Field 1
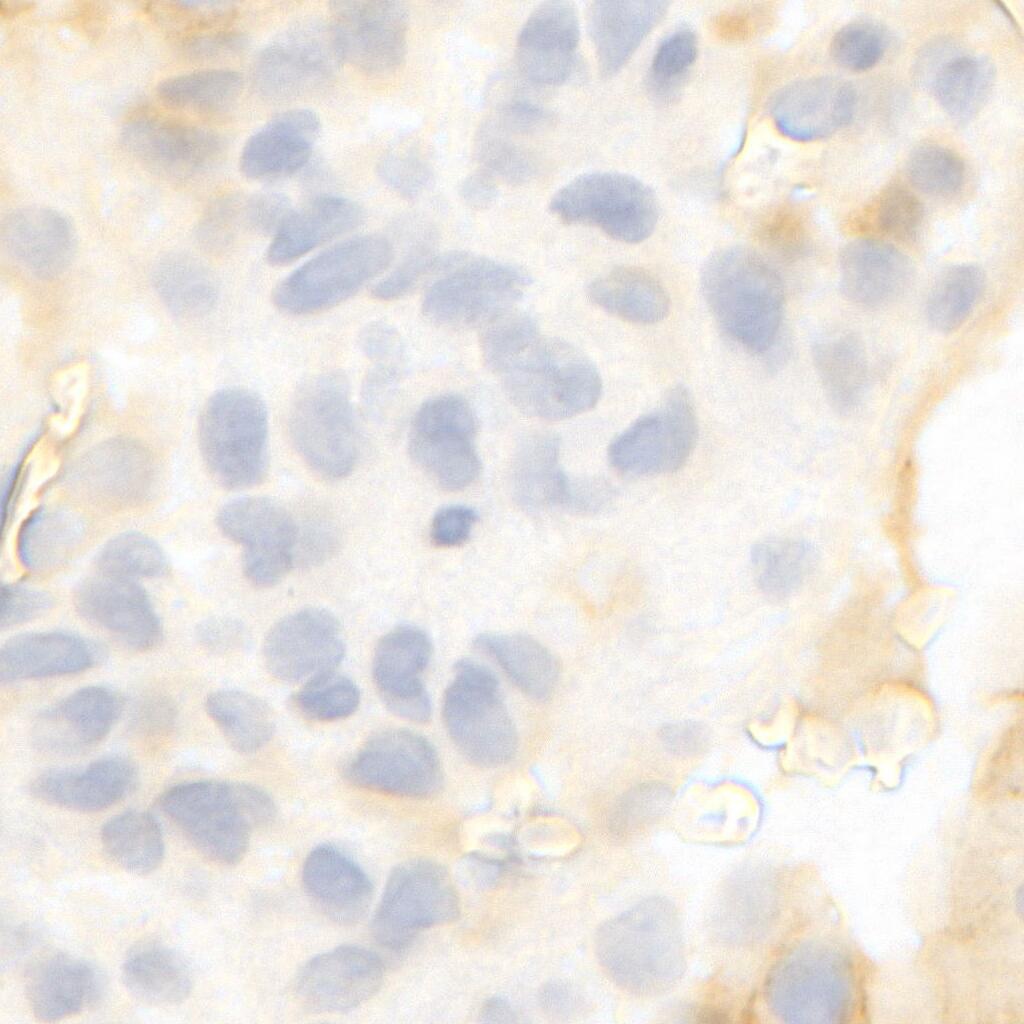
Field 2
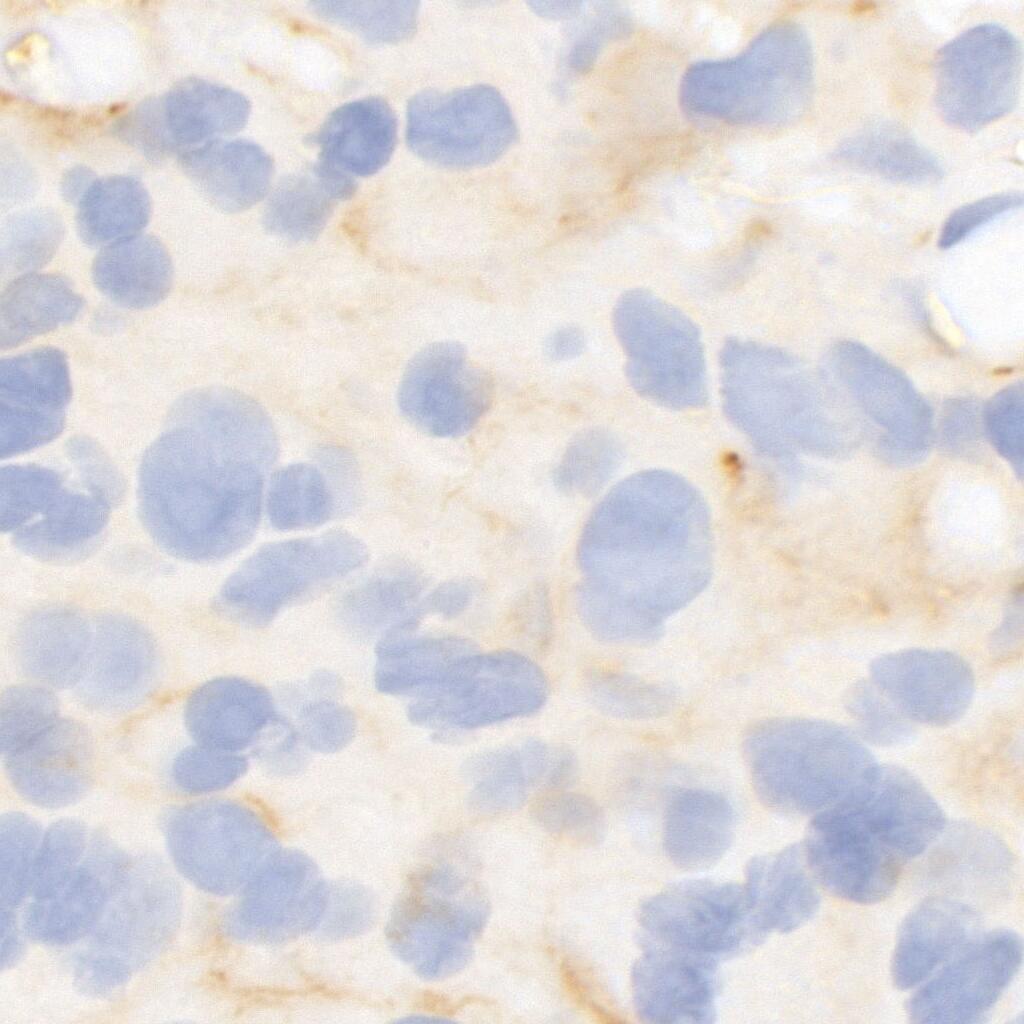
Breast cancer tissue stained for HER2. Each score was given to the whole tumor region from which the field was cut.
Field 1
The region is negative for HER2 by immunohistochemistry (score 1+).
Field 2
The region scores 1+, a score defined as faint or weak, incomplete membrane staining. The result is negative.